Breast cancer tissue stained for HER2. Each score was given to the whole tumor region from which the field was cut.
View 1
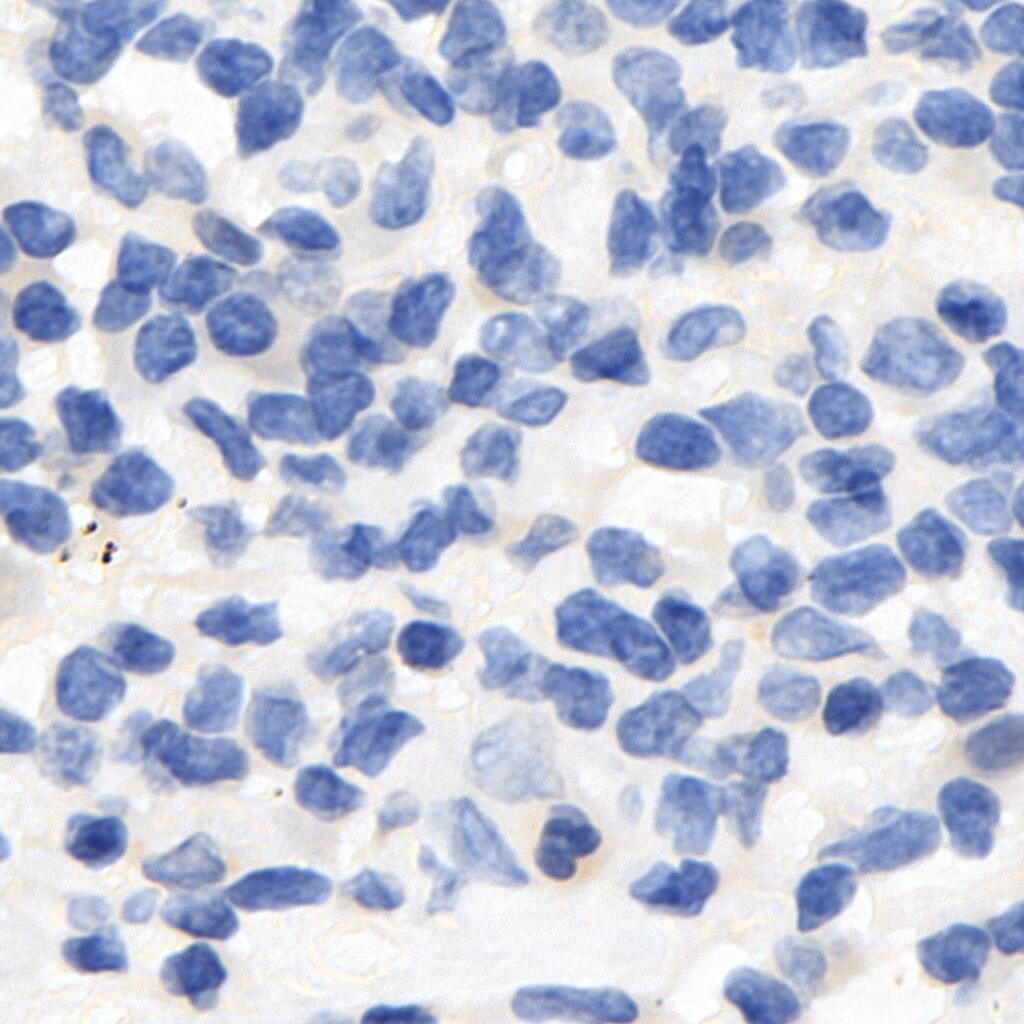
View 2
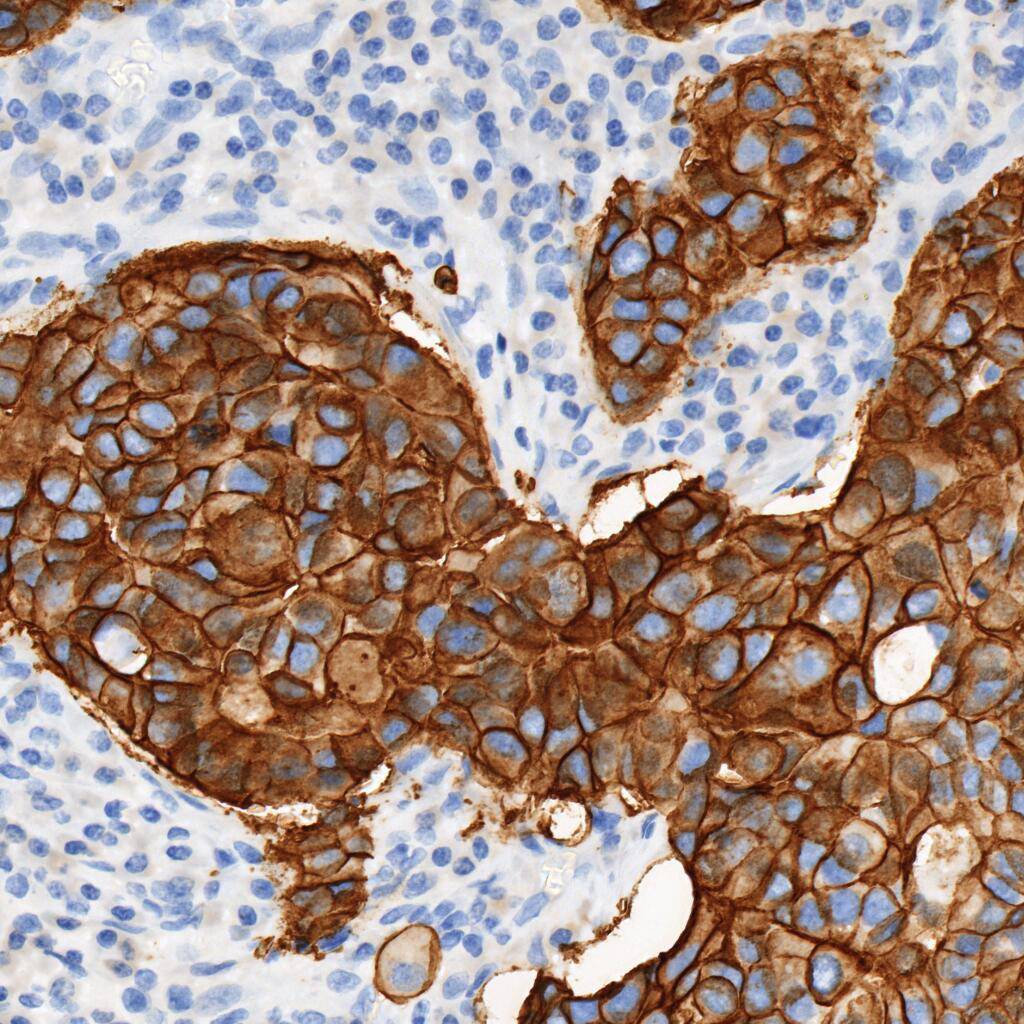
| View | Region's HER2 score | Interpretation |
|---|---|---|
| 1 | 0 | negative |
| 2 | 3+ | positive |